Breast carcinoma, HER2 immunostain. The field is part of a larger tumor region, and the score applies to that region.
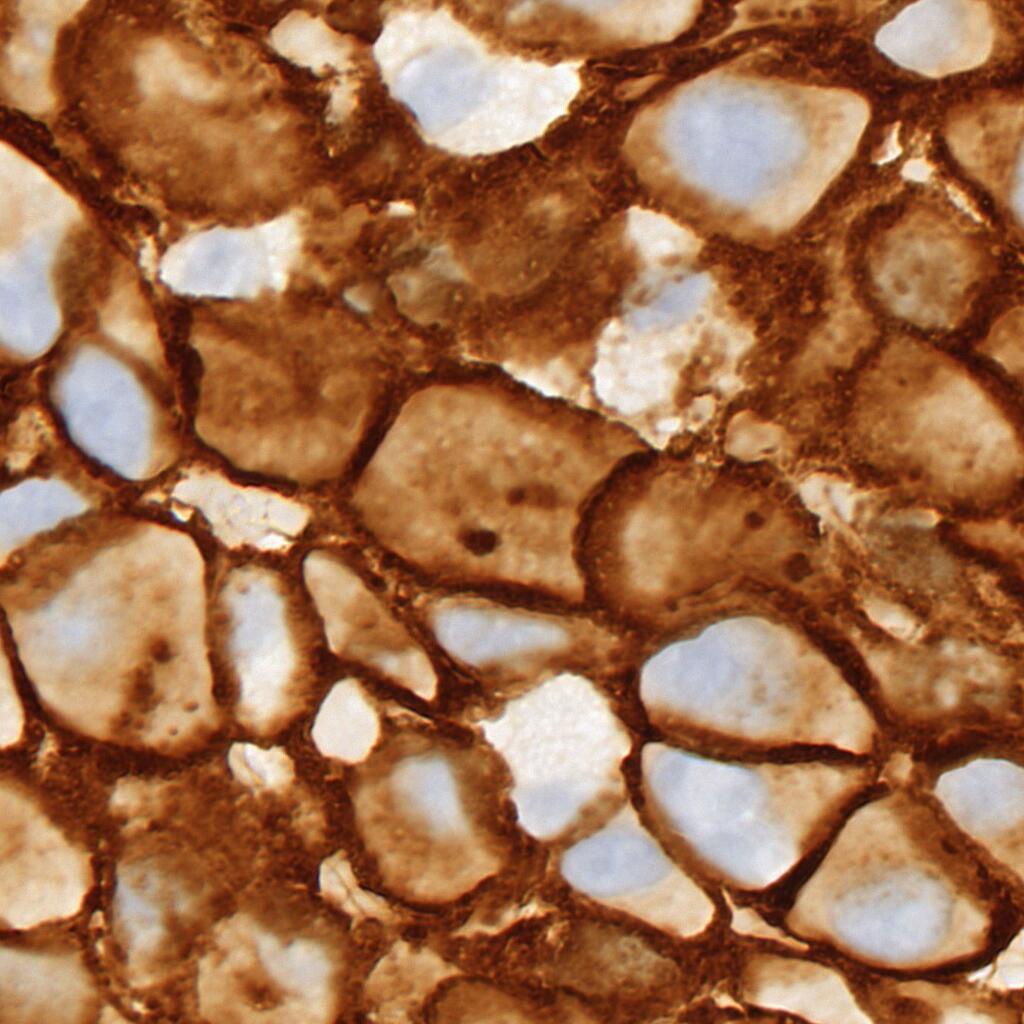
Region's HER2 IHC score: 3+, positive.